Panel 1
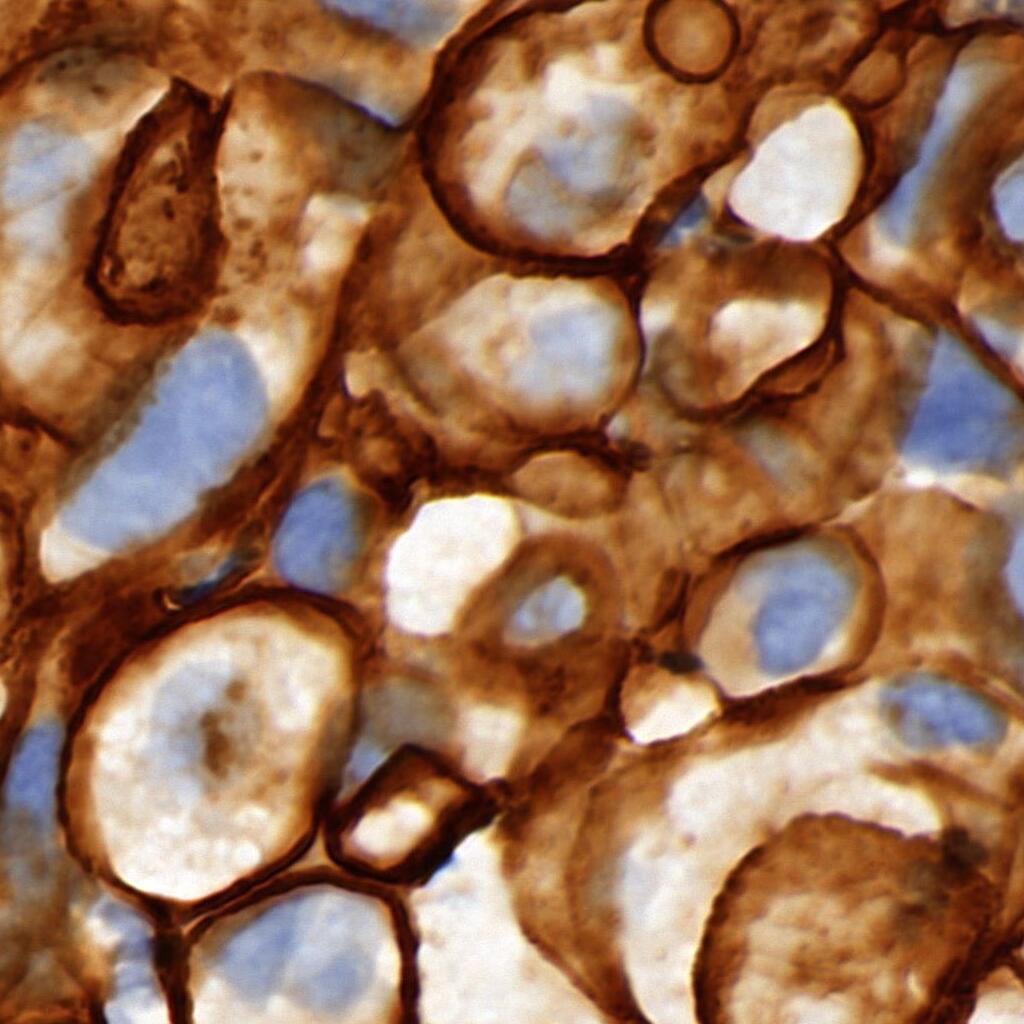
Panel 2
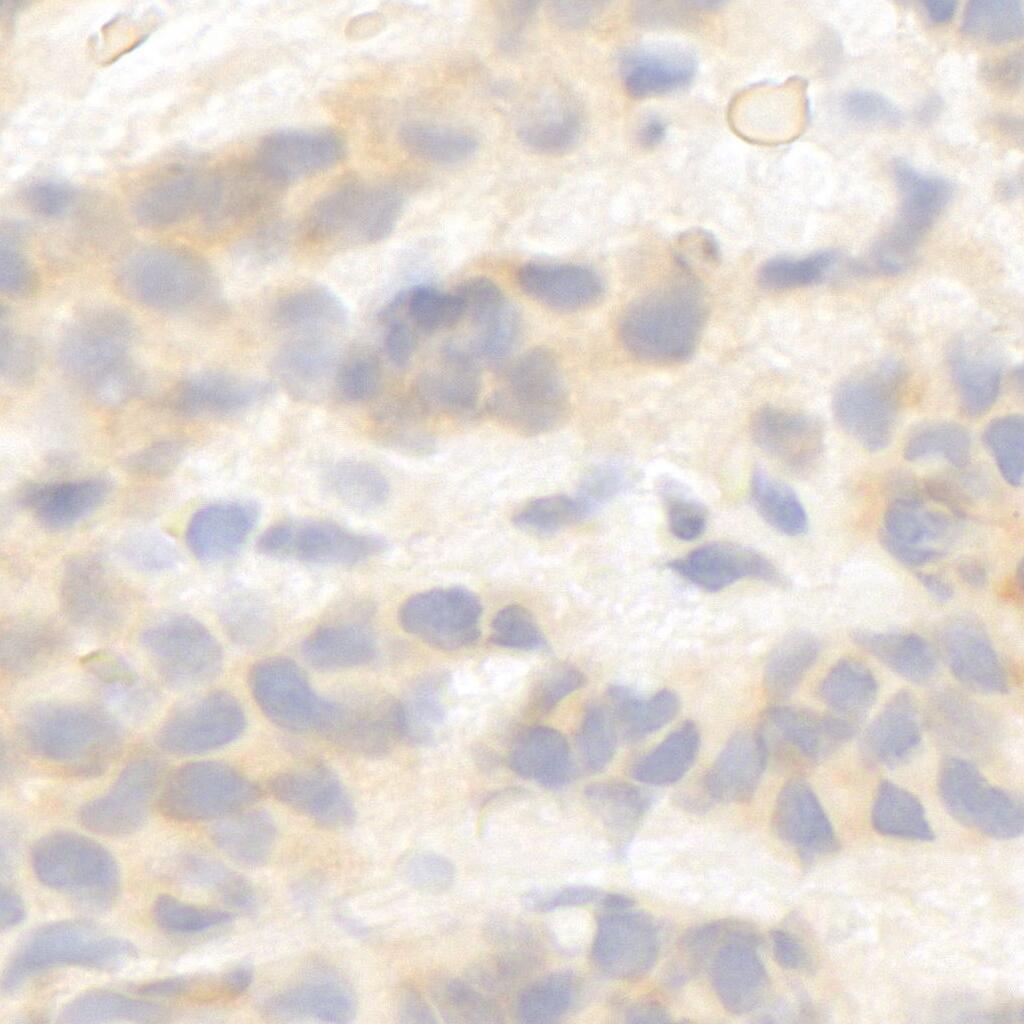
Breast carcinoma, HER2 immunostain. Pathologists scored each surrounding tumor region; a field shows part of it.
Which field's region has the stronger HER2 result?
The region of Panel 1 (3+) scores higher than the region of Panel 2 (0).
Panel 1: positive.
Panel 2: negative.